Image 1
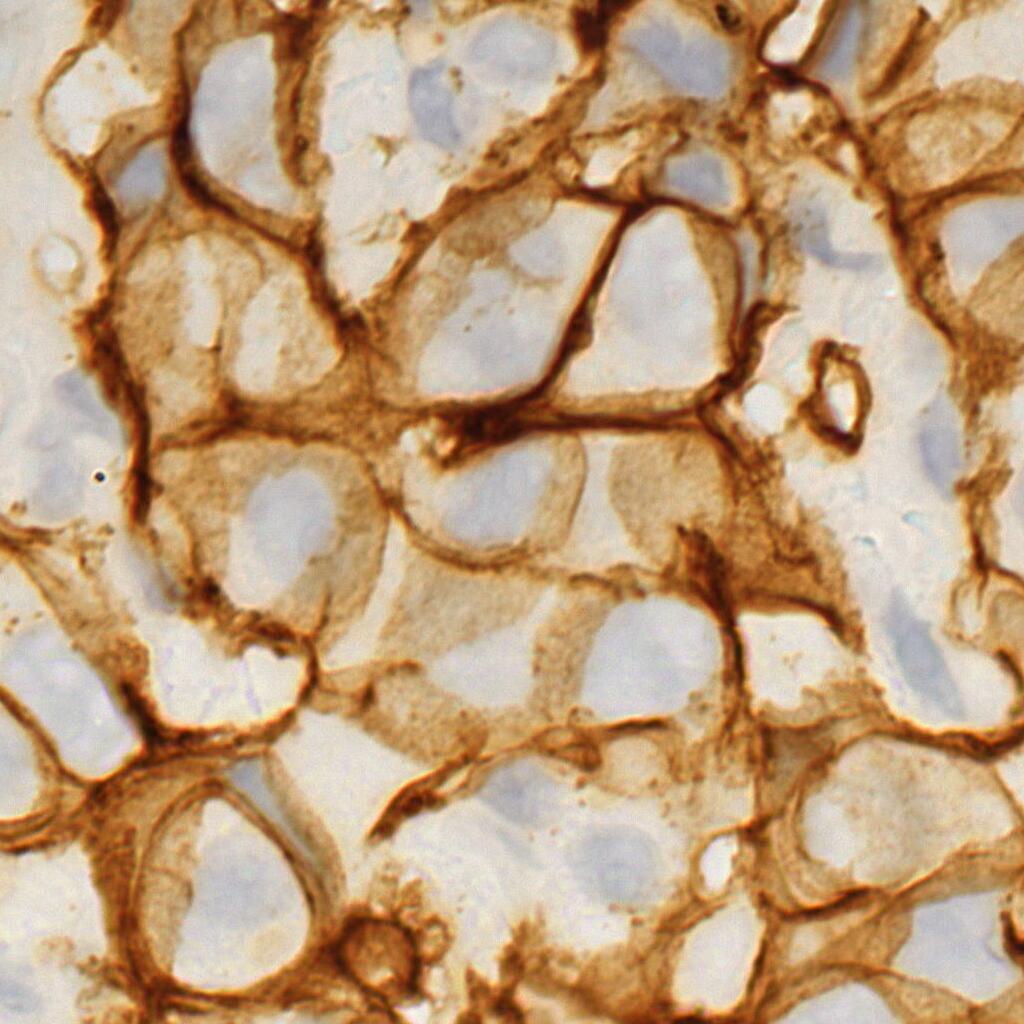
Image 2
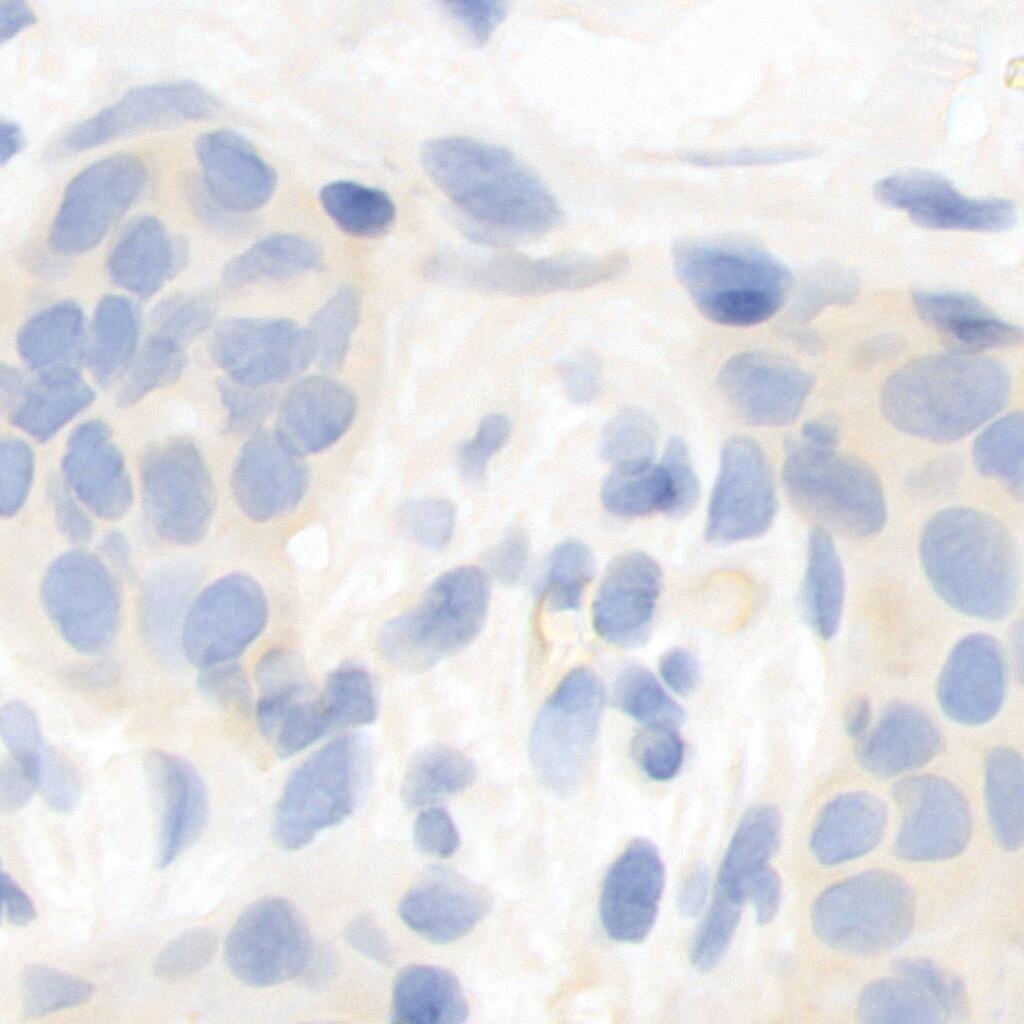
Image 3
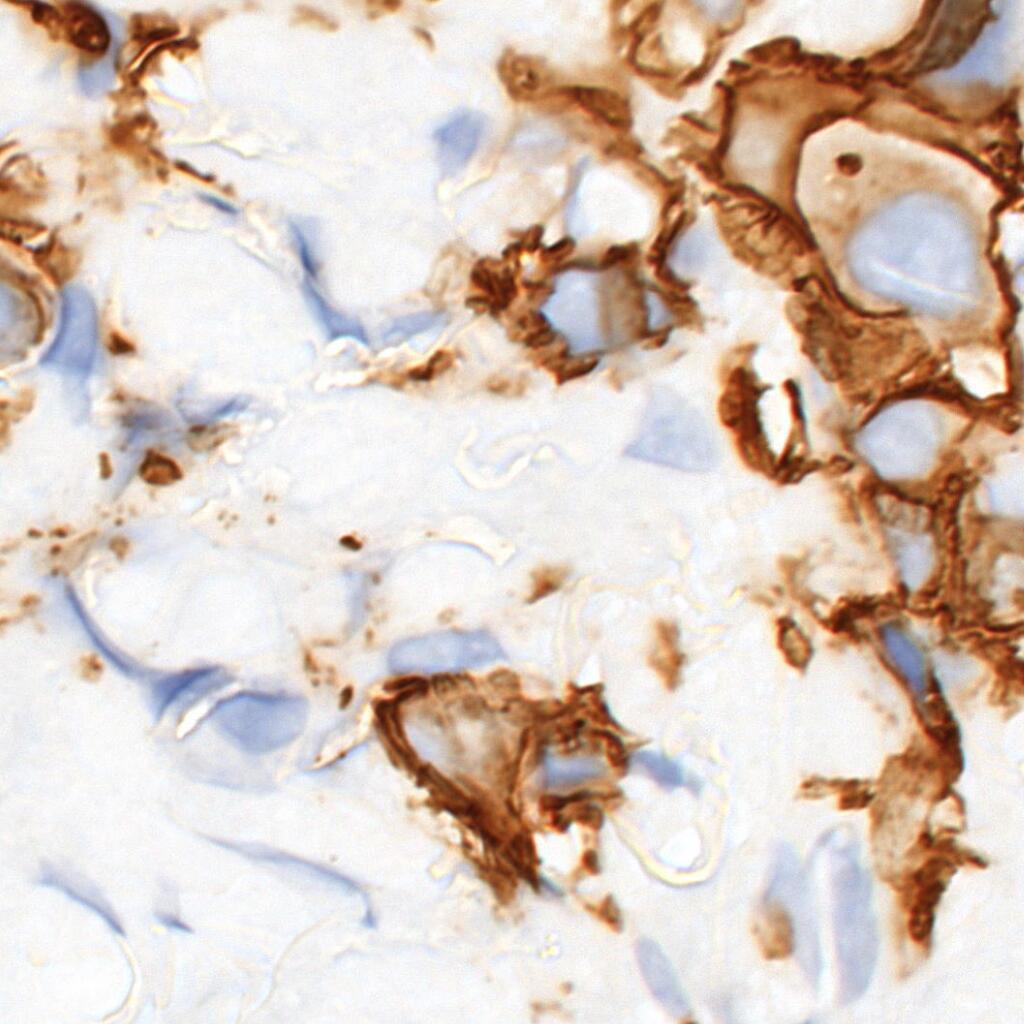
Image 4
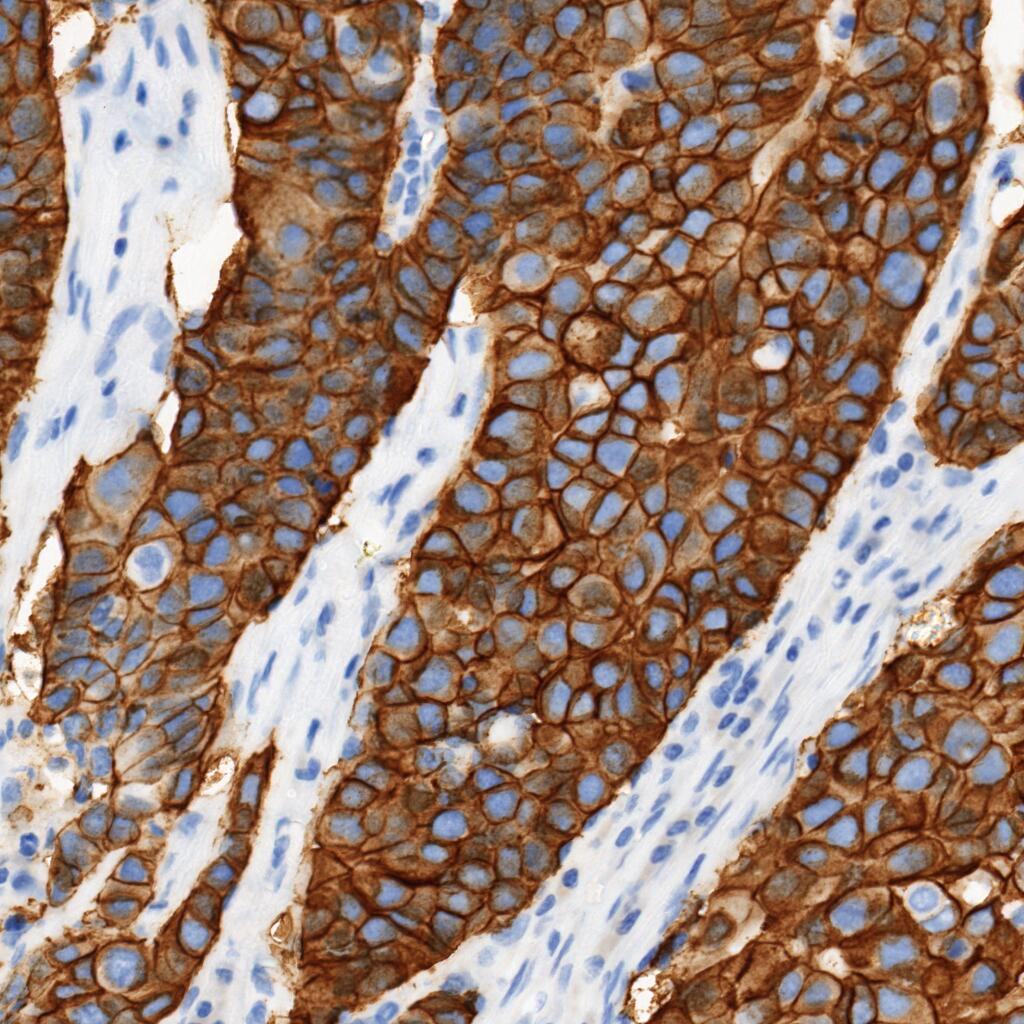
HER2 IHC of a breast tumor.
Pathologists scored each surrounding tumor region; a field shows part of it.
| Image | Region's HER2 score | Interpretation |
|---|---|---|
| 1 | 3+ | positive |
| 2 | 0 | negative |
| 3 | 3+ | positive |
| 4 | 3+ | positive |